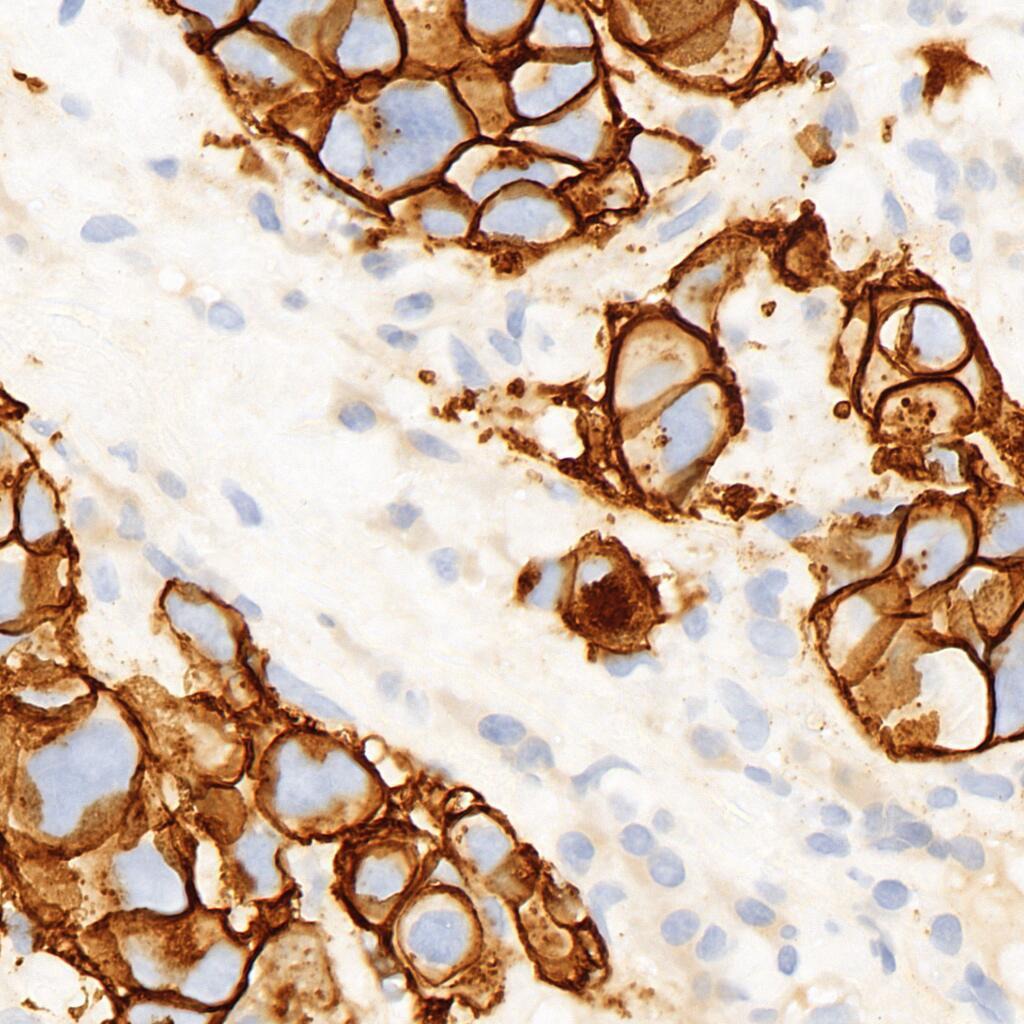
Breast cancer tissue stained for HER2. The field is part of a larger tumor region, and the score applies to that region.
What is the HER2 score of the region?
The region is positive for HER2 by immunohistochemistry (score 3+).